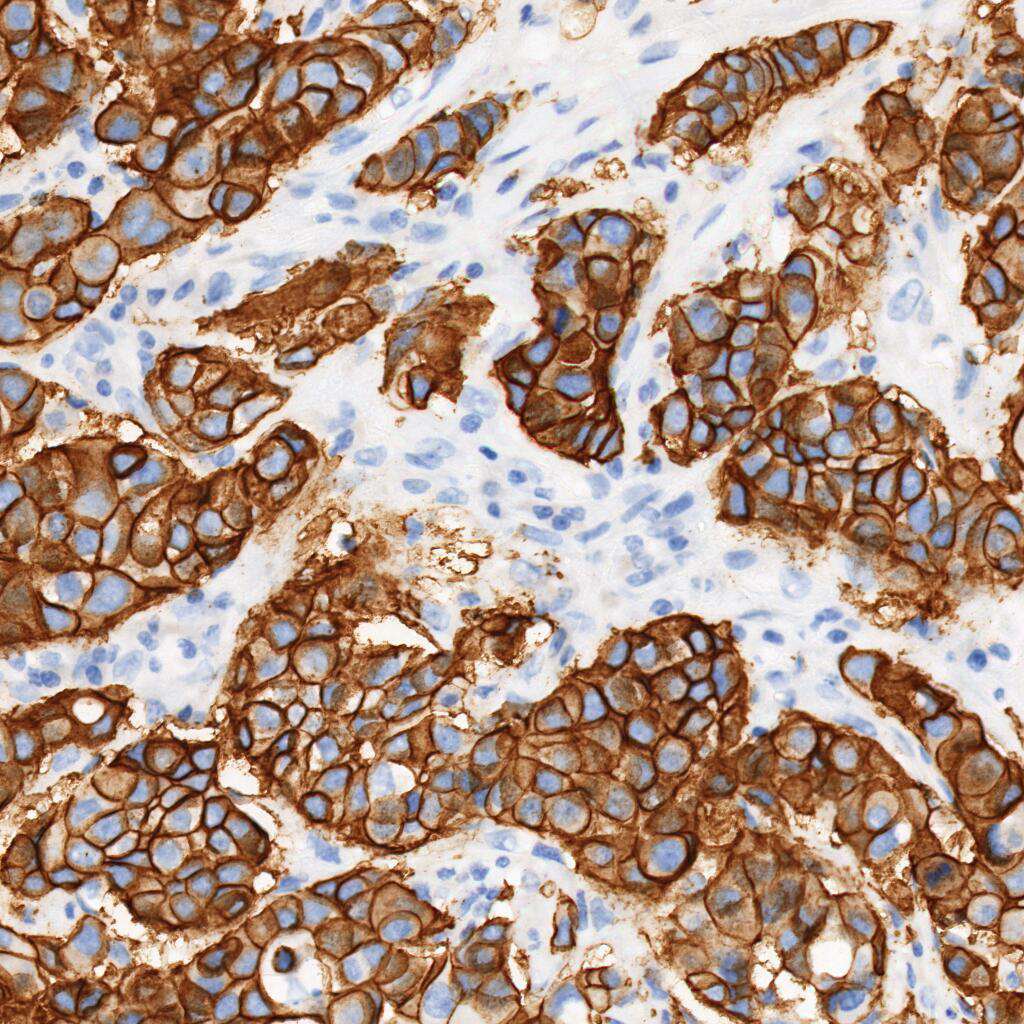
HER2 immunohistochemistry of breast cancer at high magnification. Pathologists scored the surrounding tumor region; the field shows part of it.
HER2 score of the region: 3+, positive. This score means intense, complete circumferential membrane staining in over 10% of tumor cells.